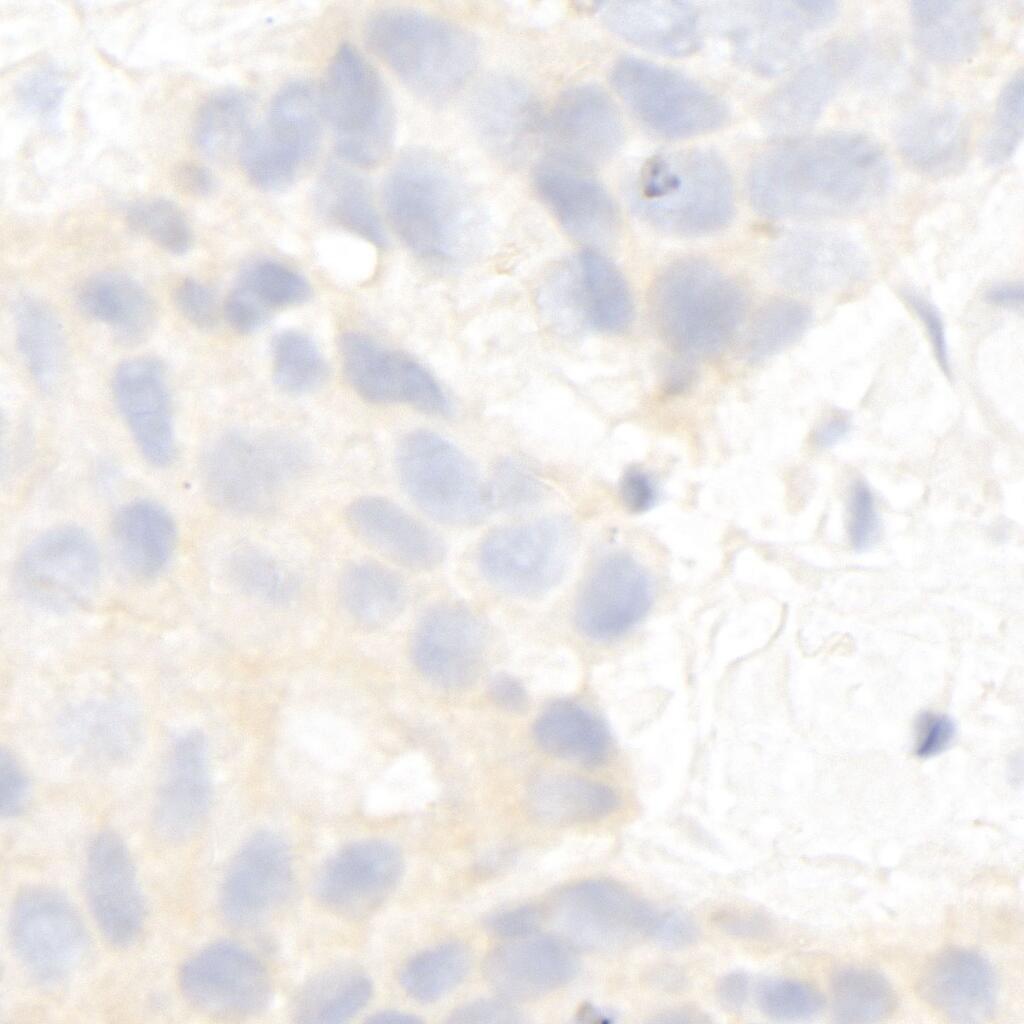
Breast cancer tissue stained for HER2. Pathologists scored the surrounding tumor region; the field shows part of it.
The region scores 0, which is negative.